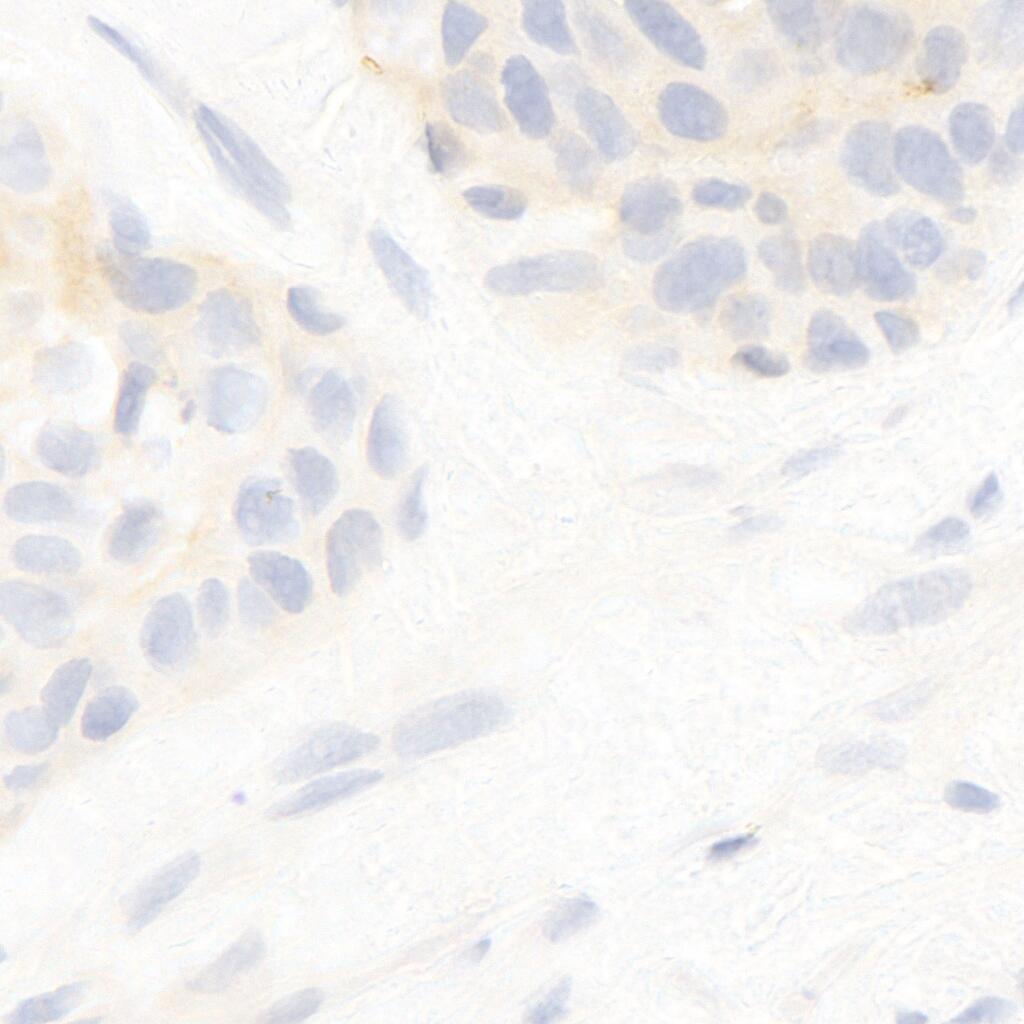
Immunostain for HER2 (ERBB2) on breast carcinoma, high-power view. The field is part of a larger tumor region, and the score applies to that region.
HER2 score of the region: 0
Interpretation: negative